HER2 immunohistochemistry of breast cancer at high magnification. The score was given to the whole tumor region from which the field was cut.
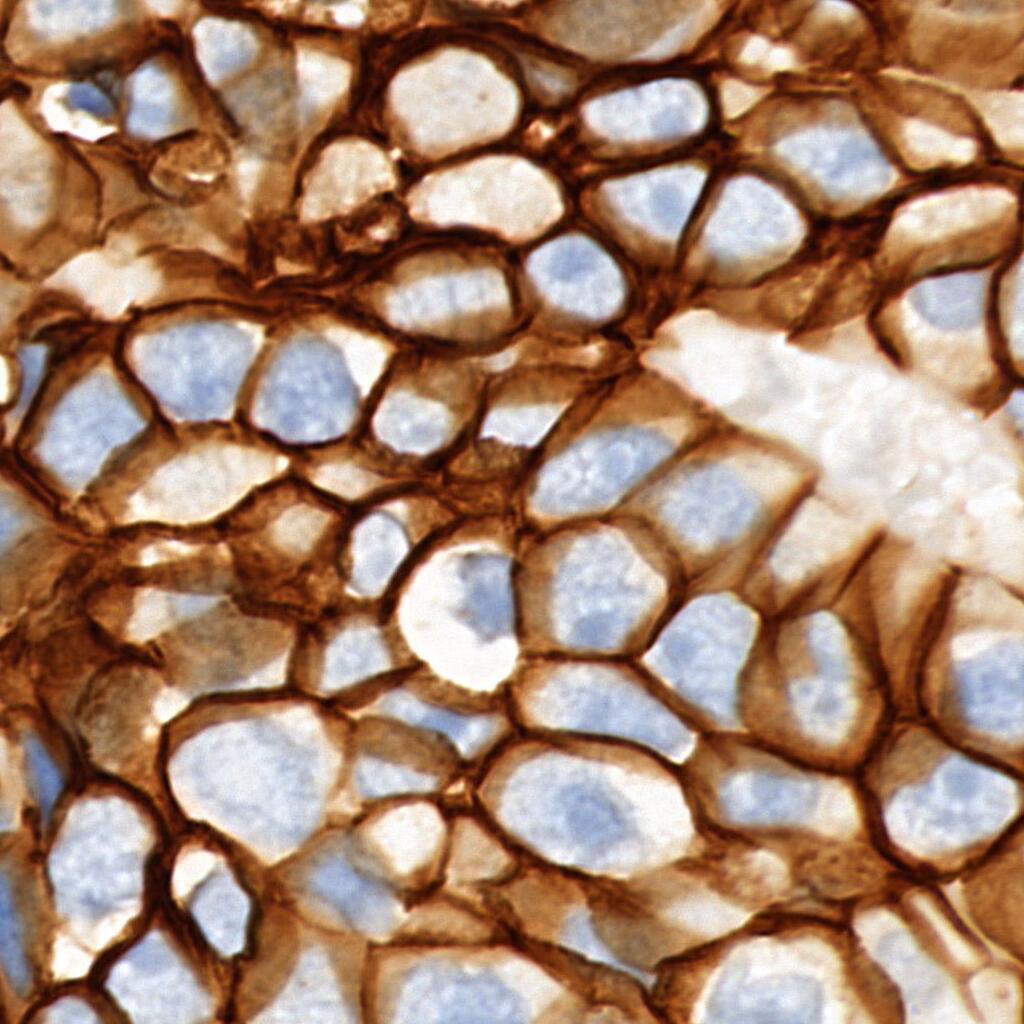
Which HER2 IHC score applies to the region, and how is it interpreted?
Region's HER2 IHC score: 3+, positive. A patient's HER2 score is read over the whole tumor, not one field.